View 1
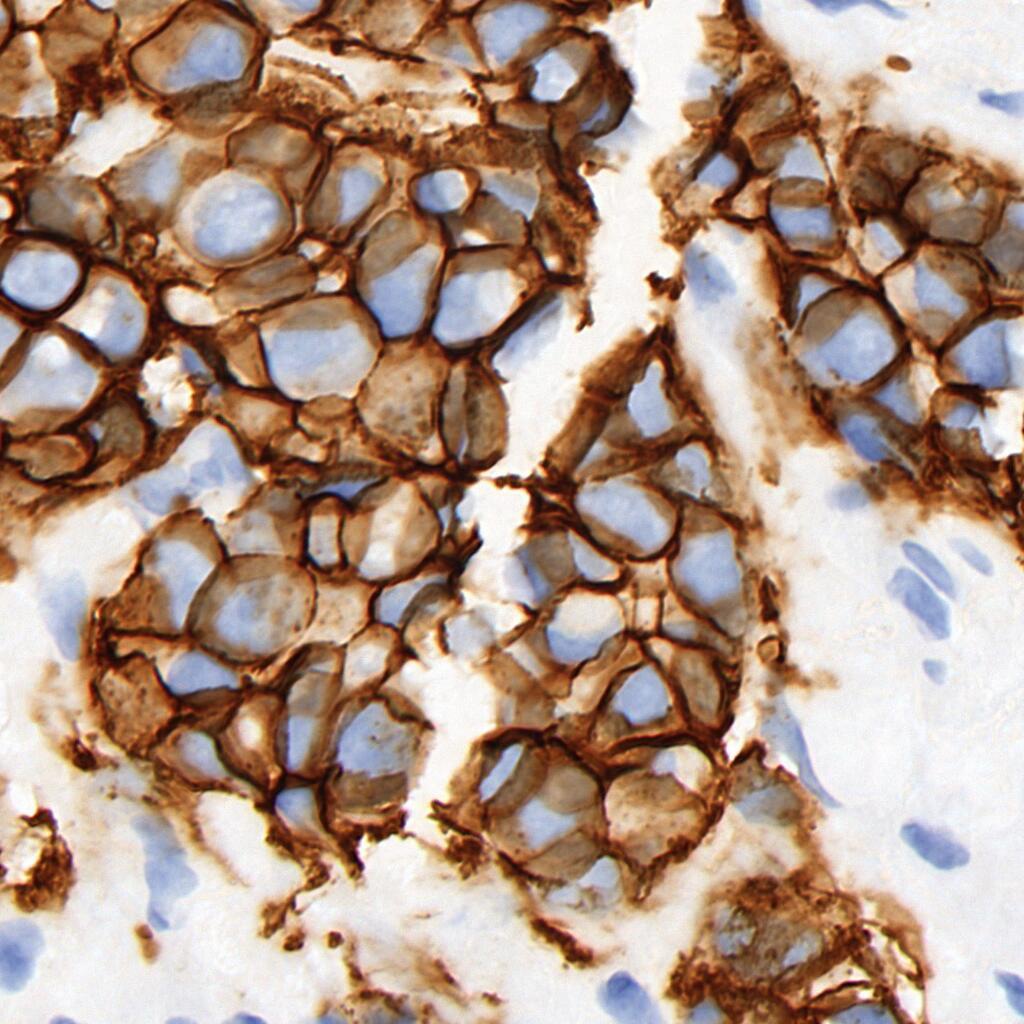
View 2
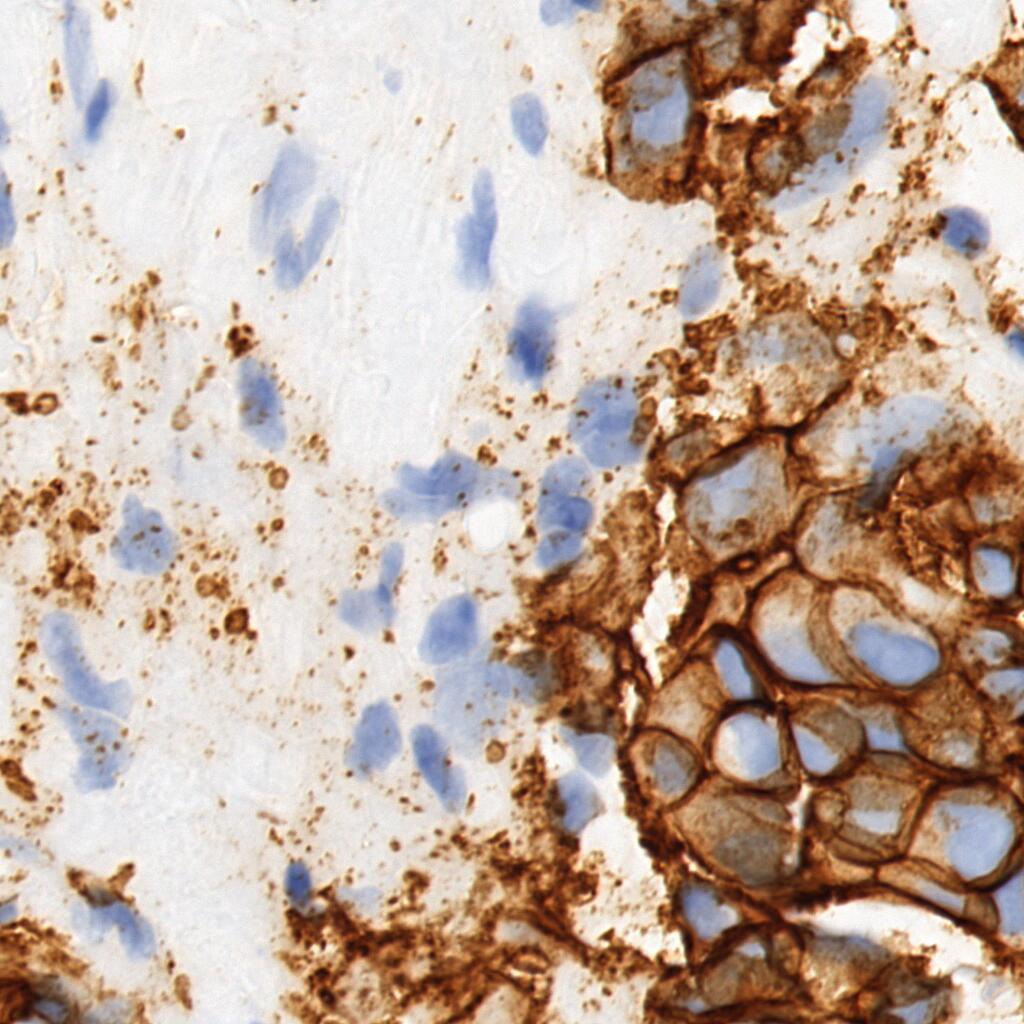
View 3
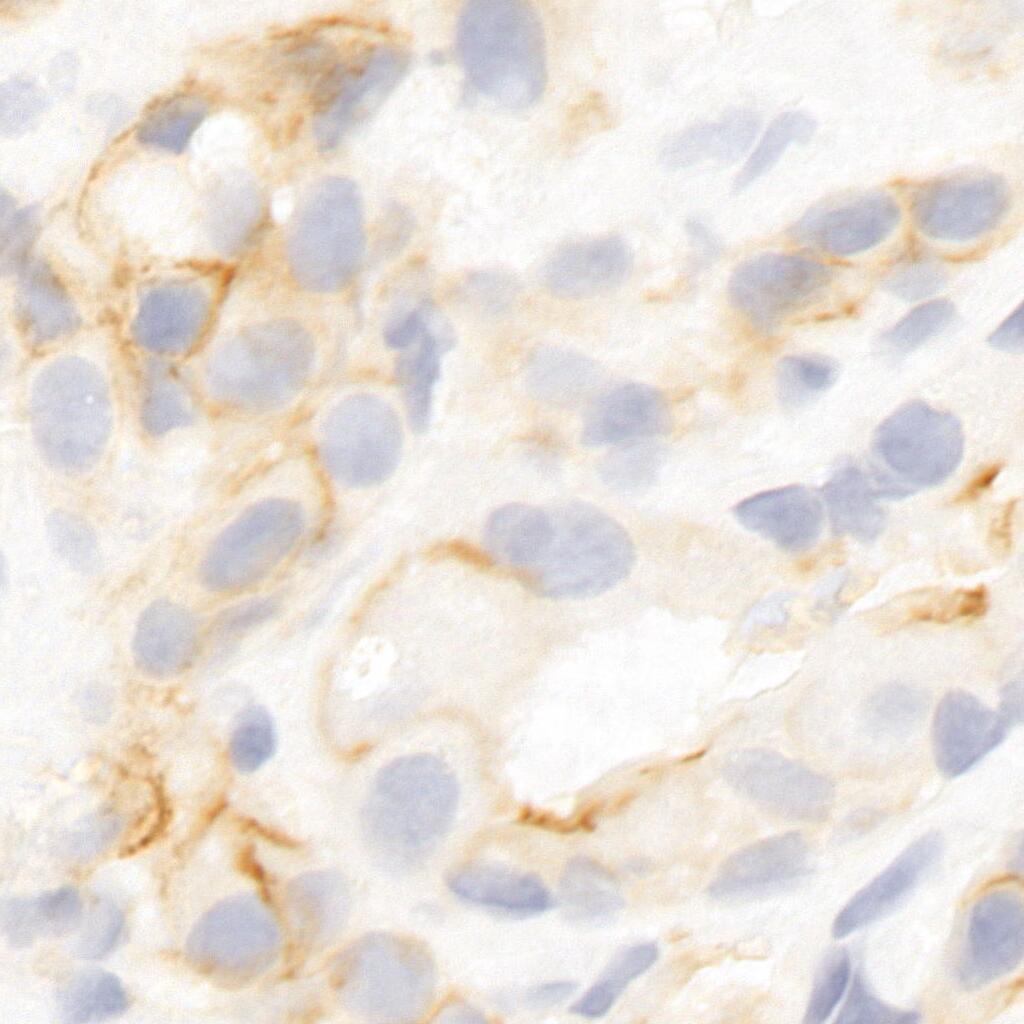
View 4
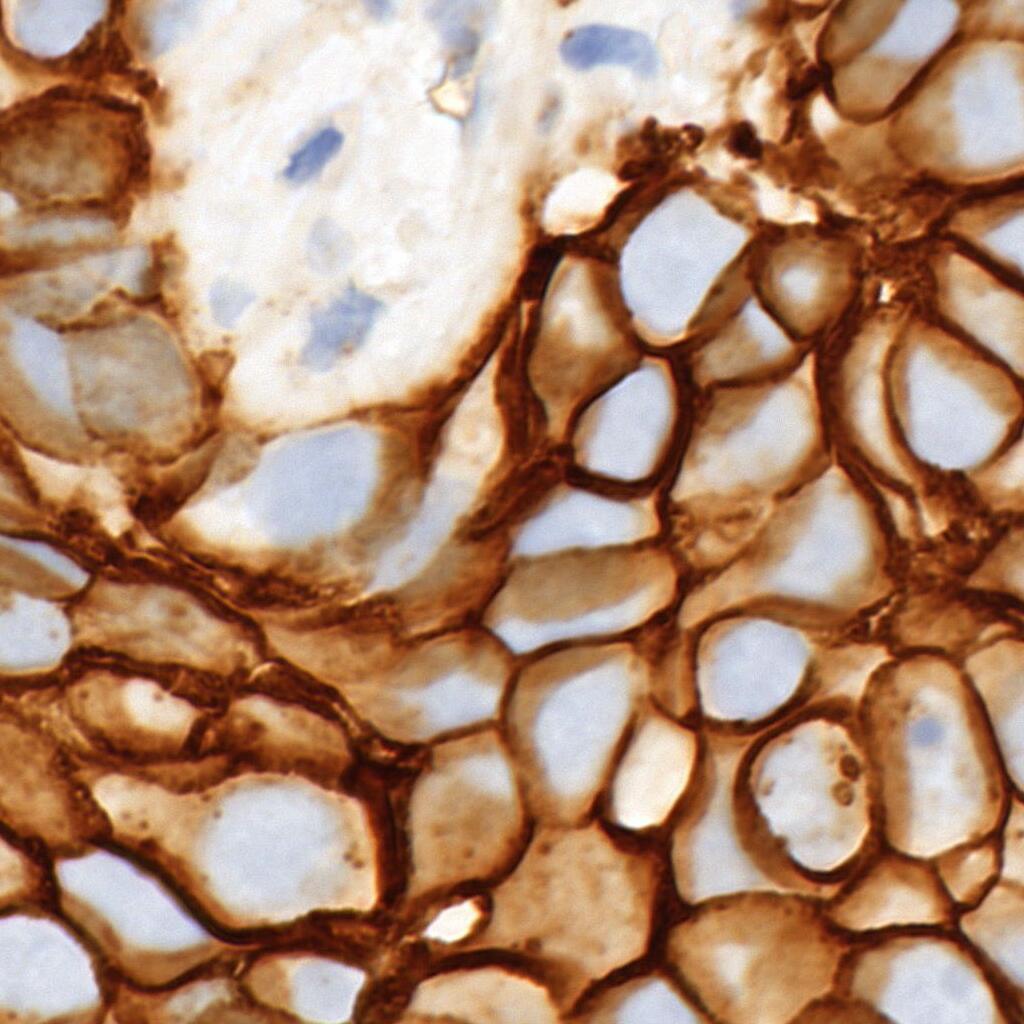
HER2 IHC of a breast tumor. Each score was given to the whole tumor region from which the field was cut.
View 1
{"region_her2_ihc_score": "3+", "interpretation": "positive"}
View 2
{"region_her2_ihc_score": "3+", "interpretation": "positive"}
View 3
{"region_her2_score": "1+", "interpretation": "negative"}
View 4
{"region_her2_score": "3+", "interpretation": "positive"}